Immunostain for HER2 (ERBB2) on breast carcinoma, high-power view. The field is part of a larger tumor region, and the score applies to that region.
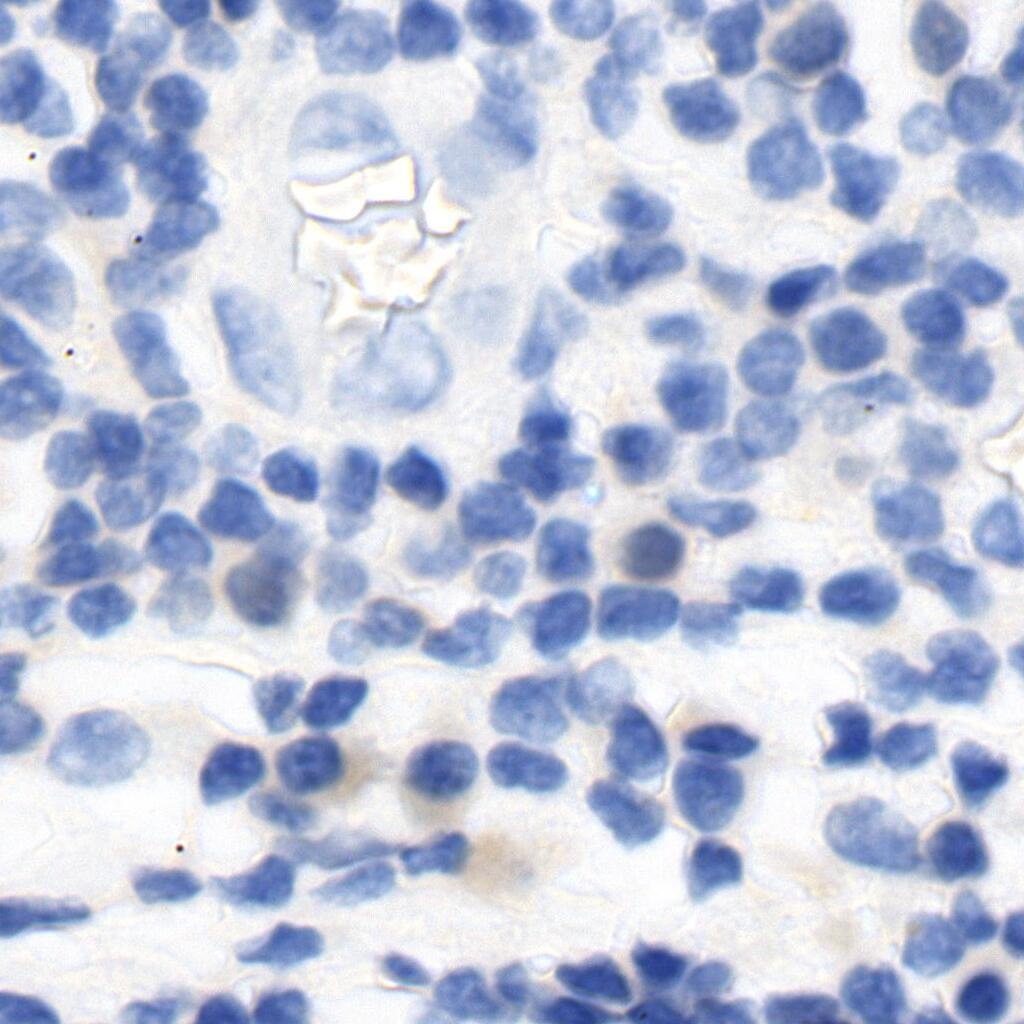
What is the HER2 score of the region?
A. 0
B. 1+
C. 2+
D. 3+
A. 0